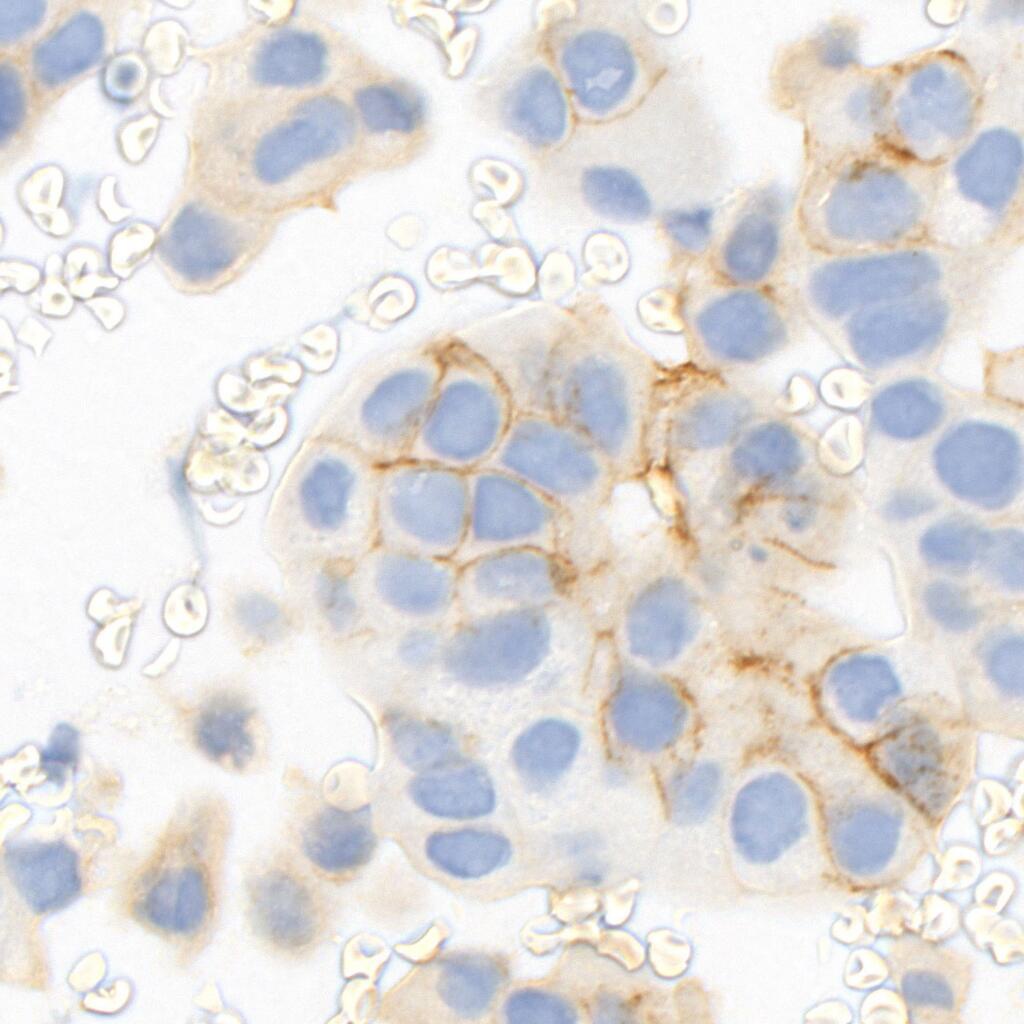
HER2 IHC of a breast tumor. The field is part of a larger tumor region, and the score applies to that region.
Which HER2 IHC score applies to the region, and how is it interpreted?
Region's HER2 IHC score: 1+ (negative). One field does not decide a patient's score, which is read over all tumor cells in the specimen.